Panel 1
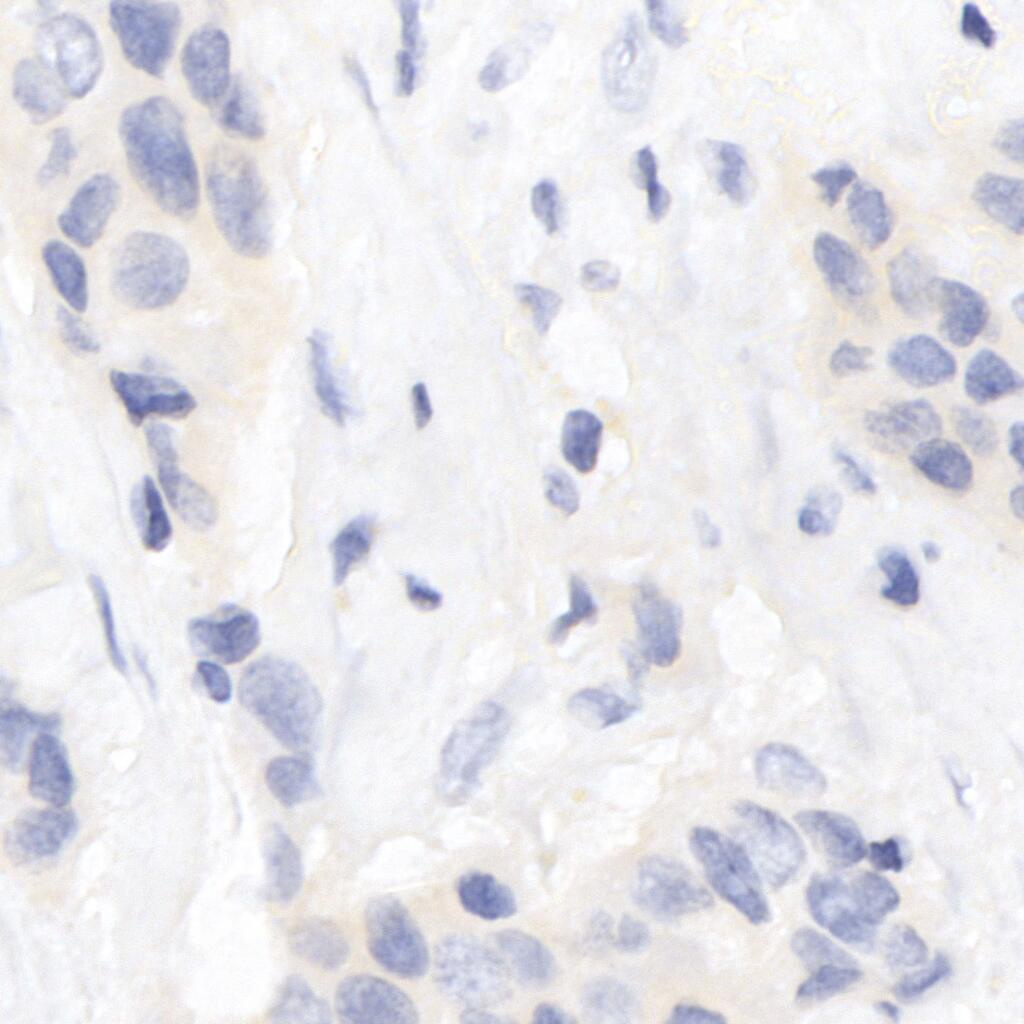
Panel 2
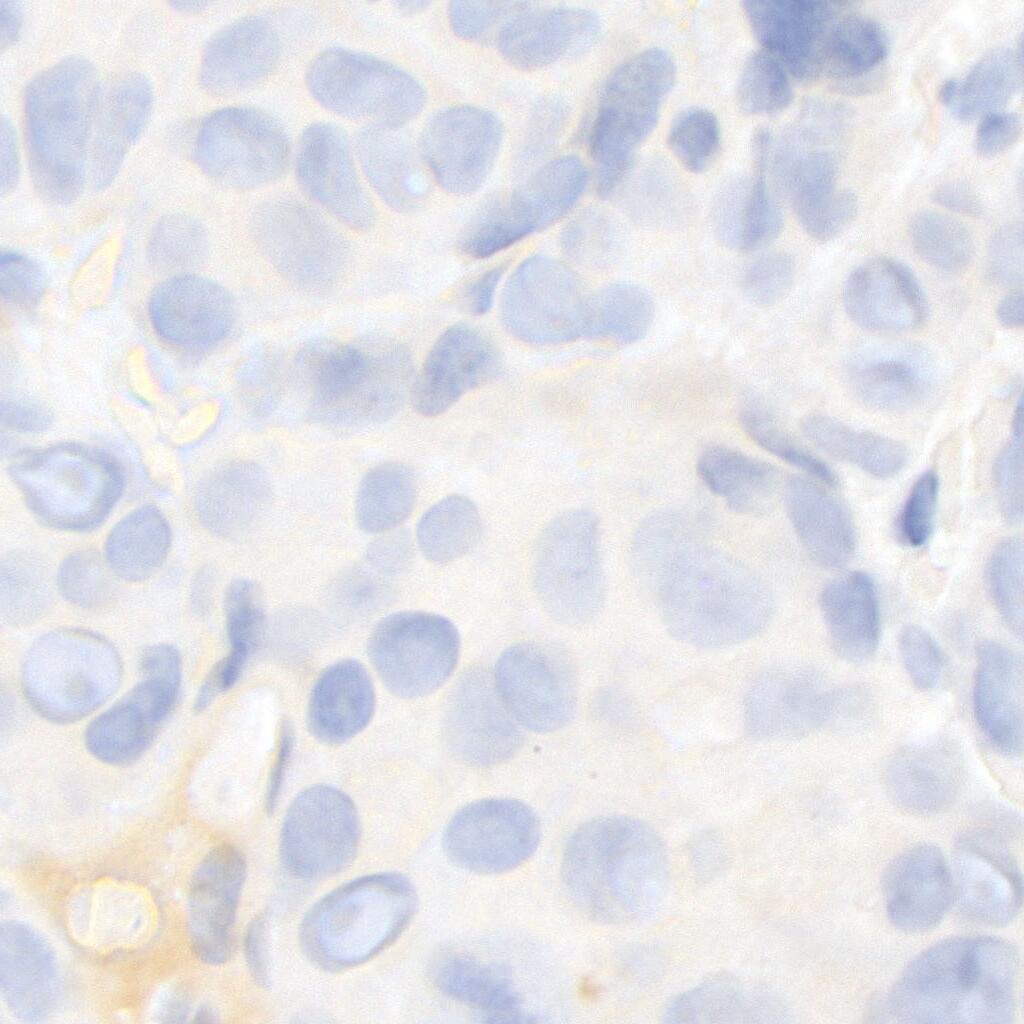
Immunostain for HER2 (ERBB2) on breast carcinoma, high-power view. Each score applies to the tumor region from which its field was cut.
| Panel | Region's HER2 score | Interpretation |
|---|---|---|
| 1 | 0 | negative |
| 2 | 0 | negative |